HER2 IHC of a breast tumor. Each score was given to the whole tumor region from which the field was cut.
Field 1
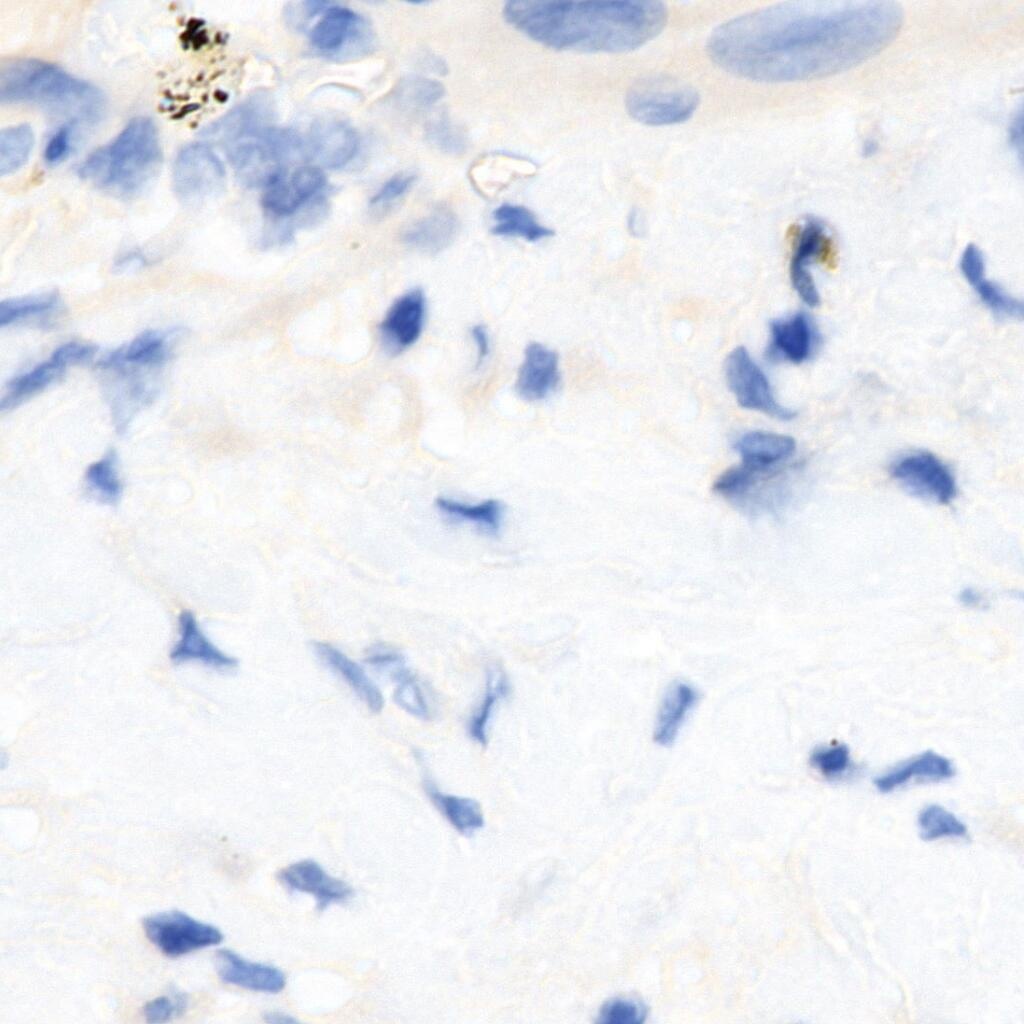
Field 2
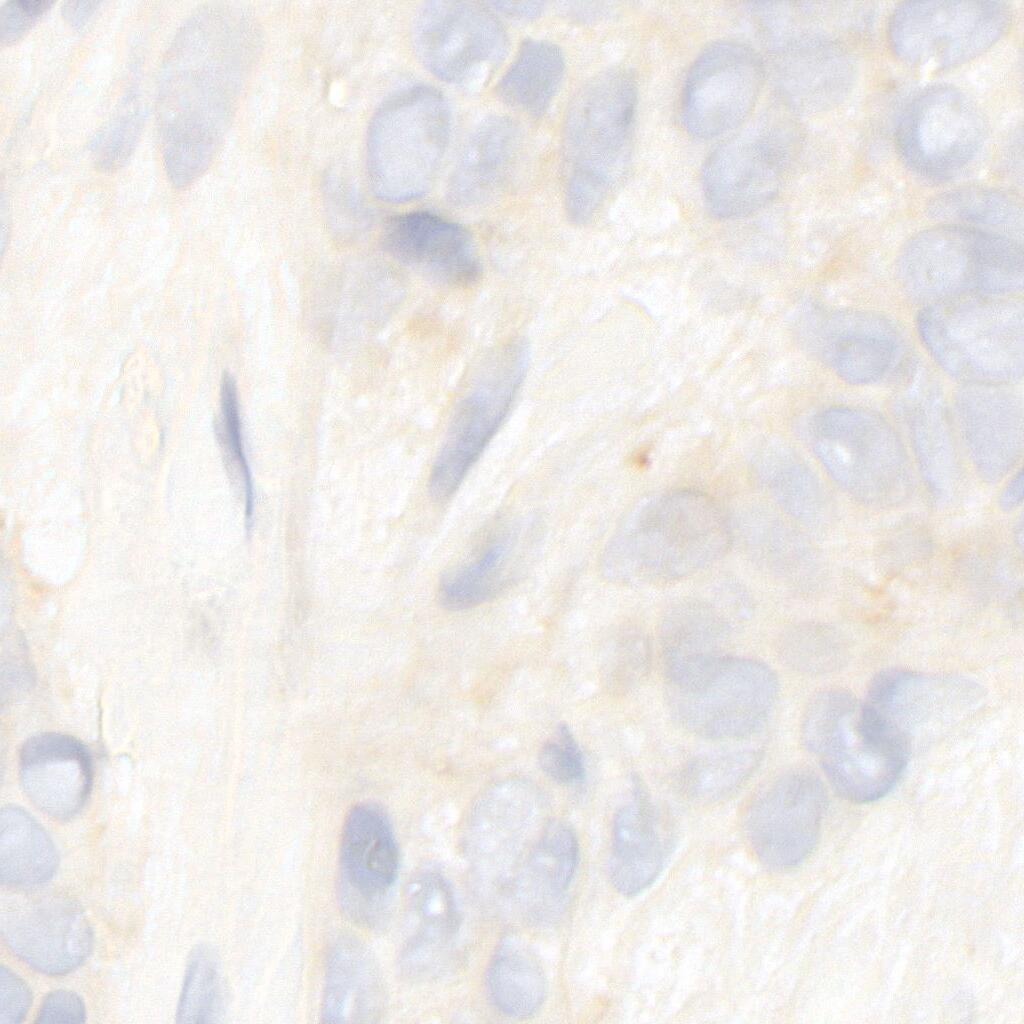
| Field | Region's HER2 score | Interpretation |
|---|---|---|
| 1 | 0 | negative |
| 2 | 0 | negative |